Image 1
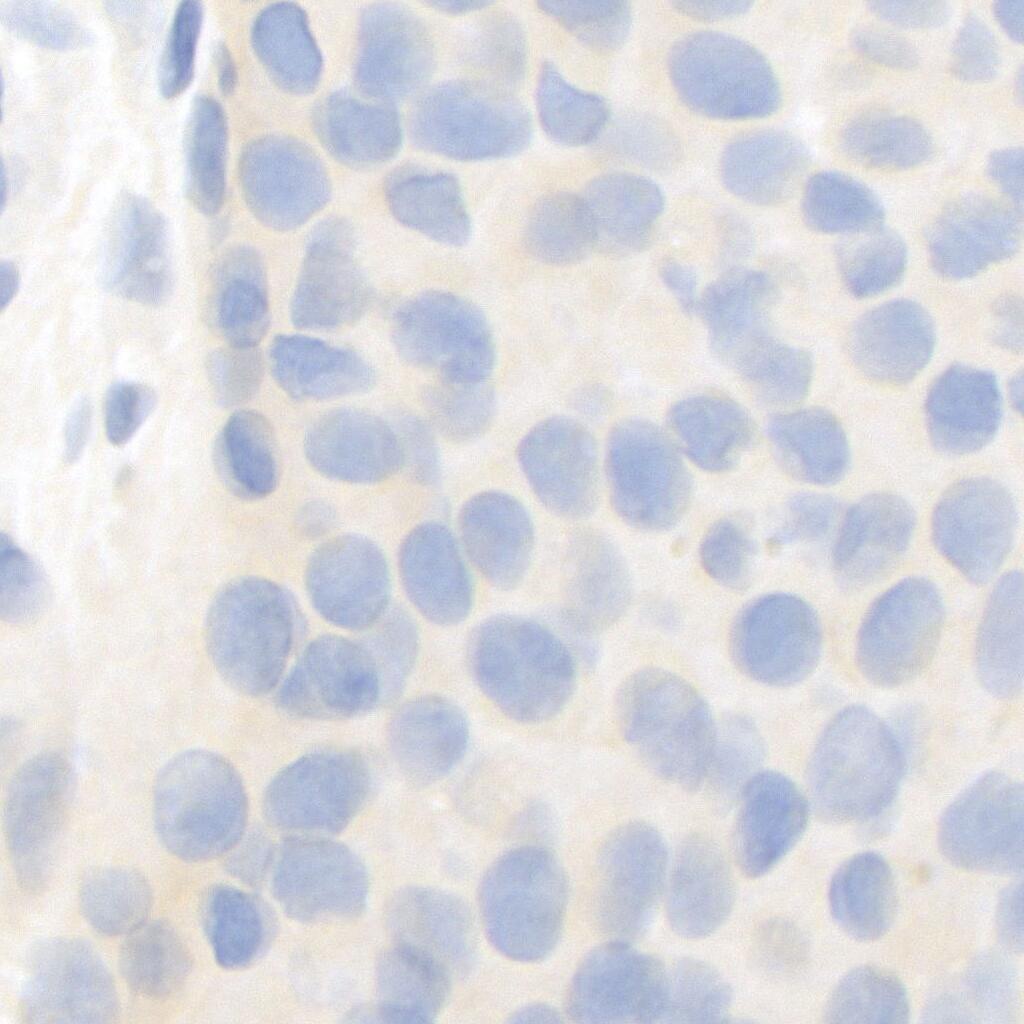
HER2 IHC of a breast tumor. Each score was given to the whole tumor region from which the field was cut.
The region scores 0, which is negative.
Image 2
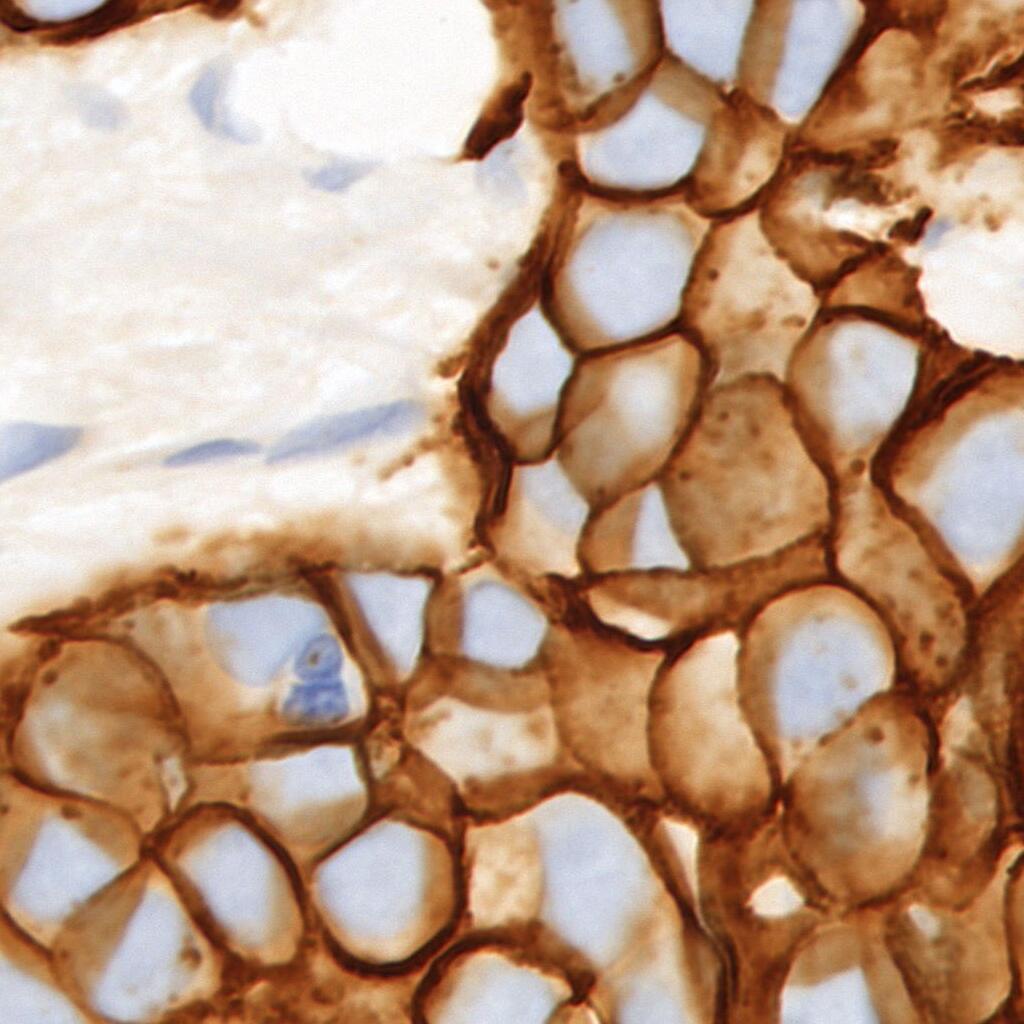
HER2 score of the region: 3+, positive. This score means intense, complete circumferential membrane staining in over 10% of tumor cells.